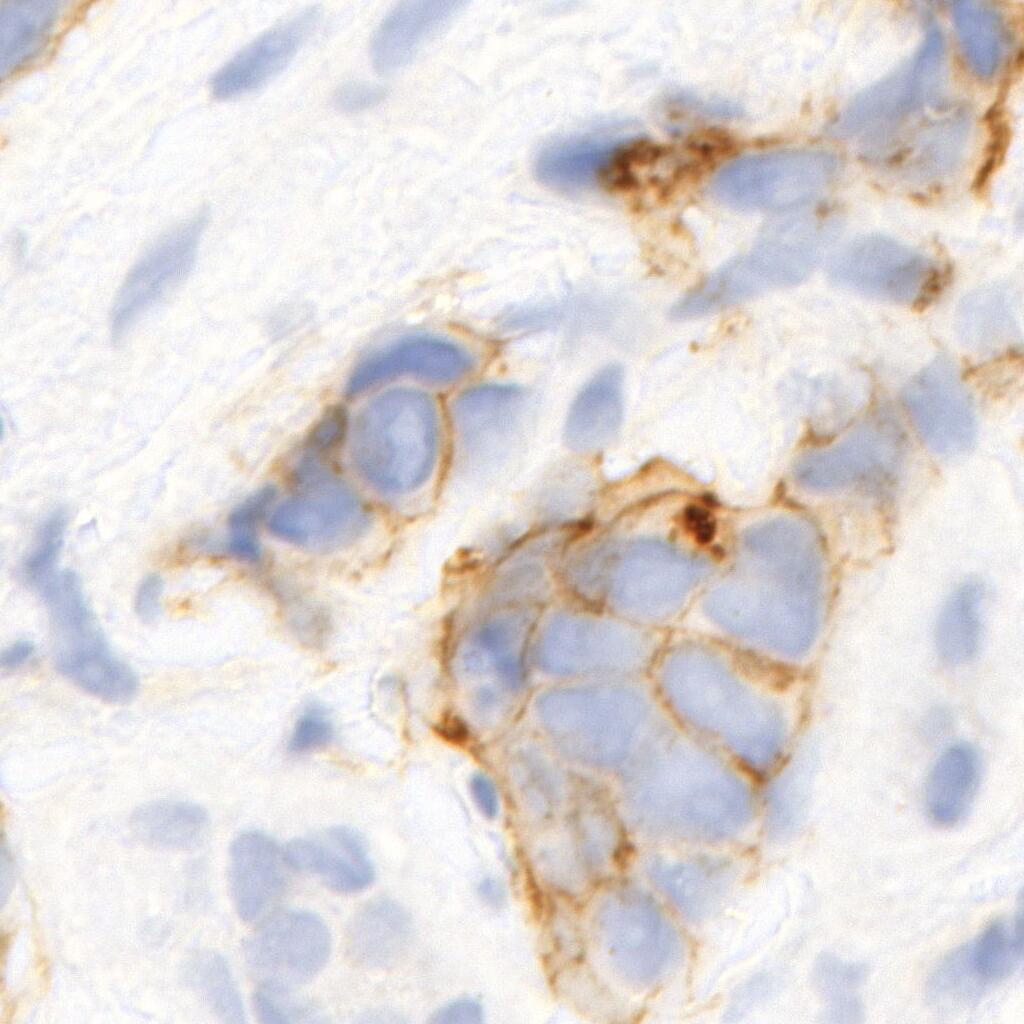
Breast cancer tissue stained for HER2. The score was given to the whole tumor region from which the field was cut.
IHC score of the tumor region: 1+
Interpretation: negative